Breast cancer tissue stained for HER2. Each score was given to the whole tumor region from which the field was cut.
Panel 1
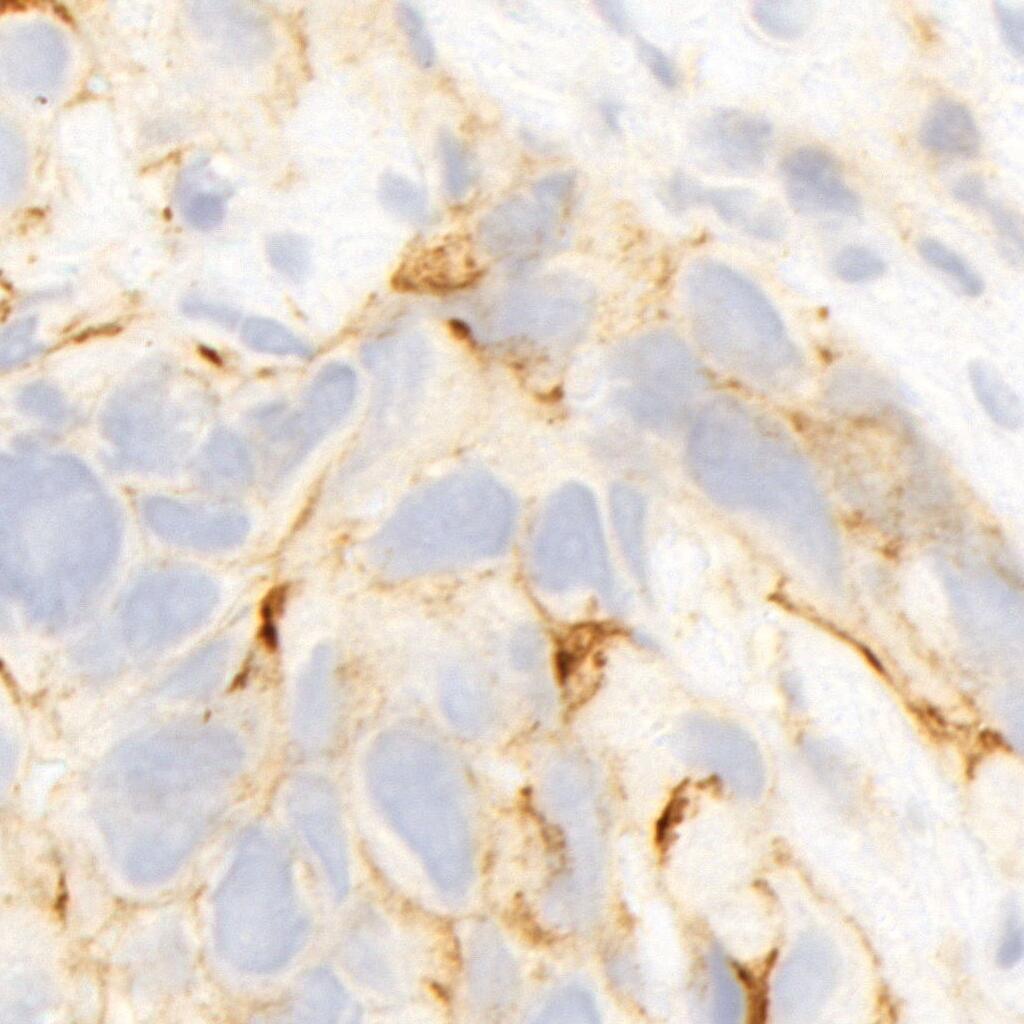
The region scores 1+, which is negative.
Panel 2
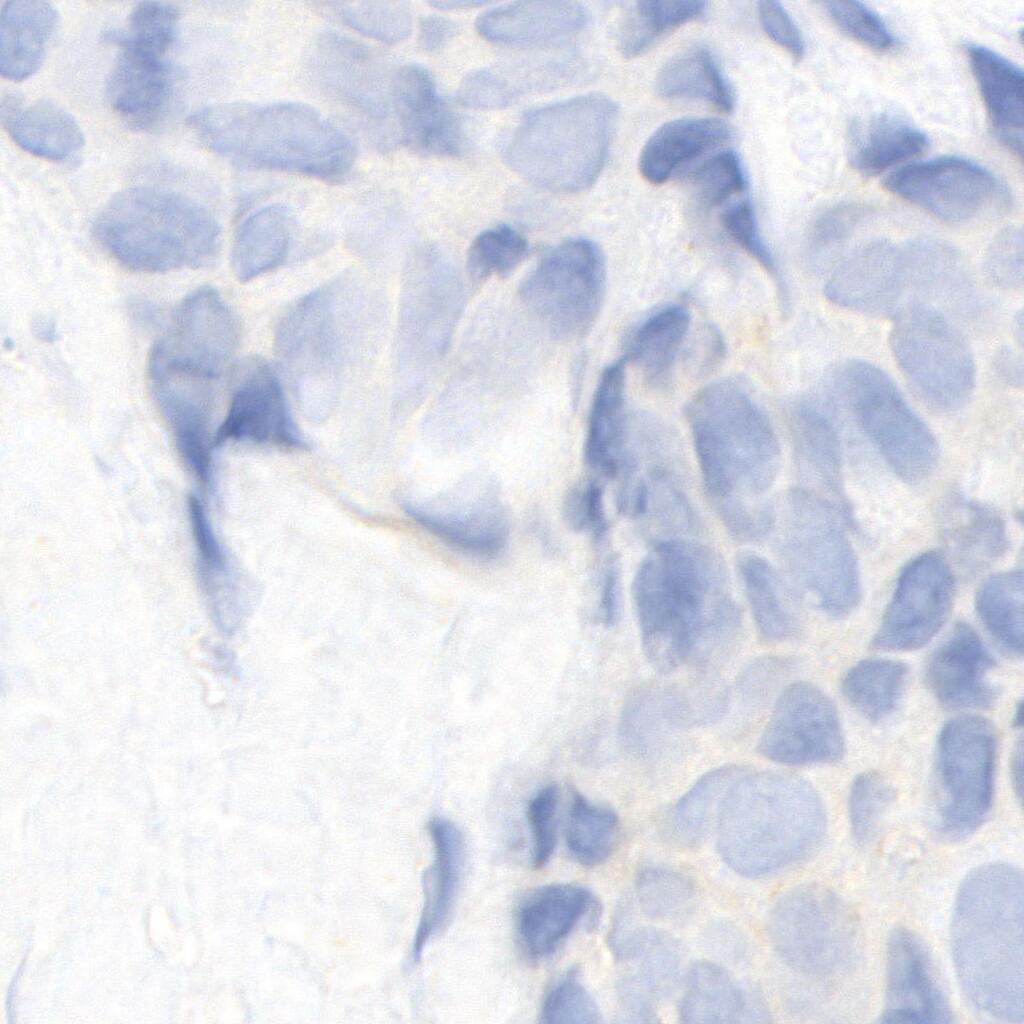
The region is negative for HER2 by immunohistochemistry (score 0).
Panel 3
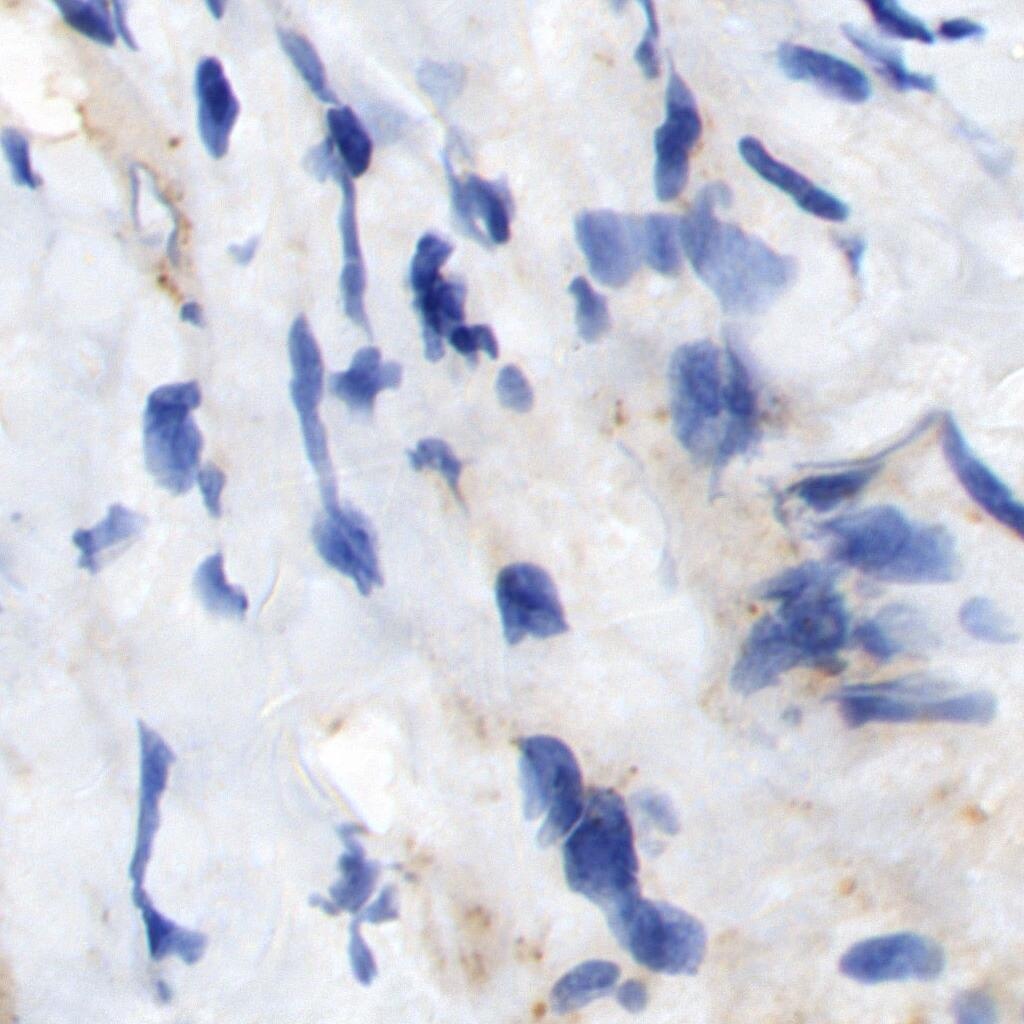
HER2 score of the region: 0, negative.
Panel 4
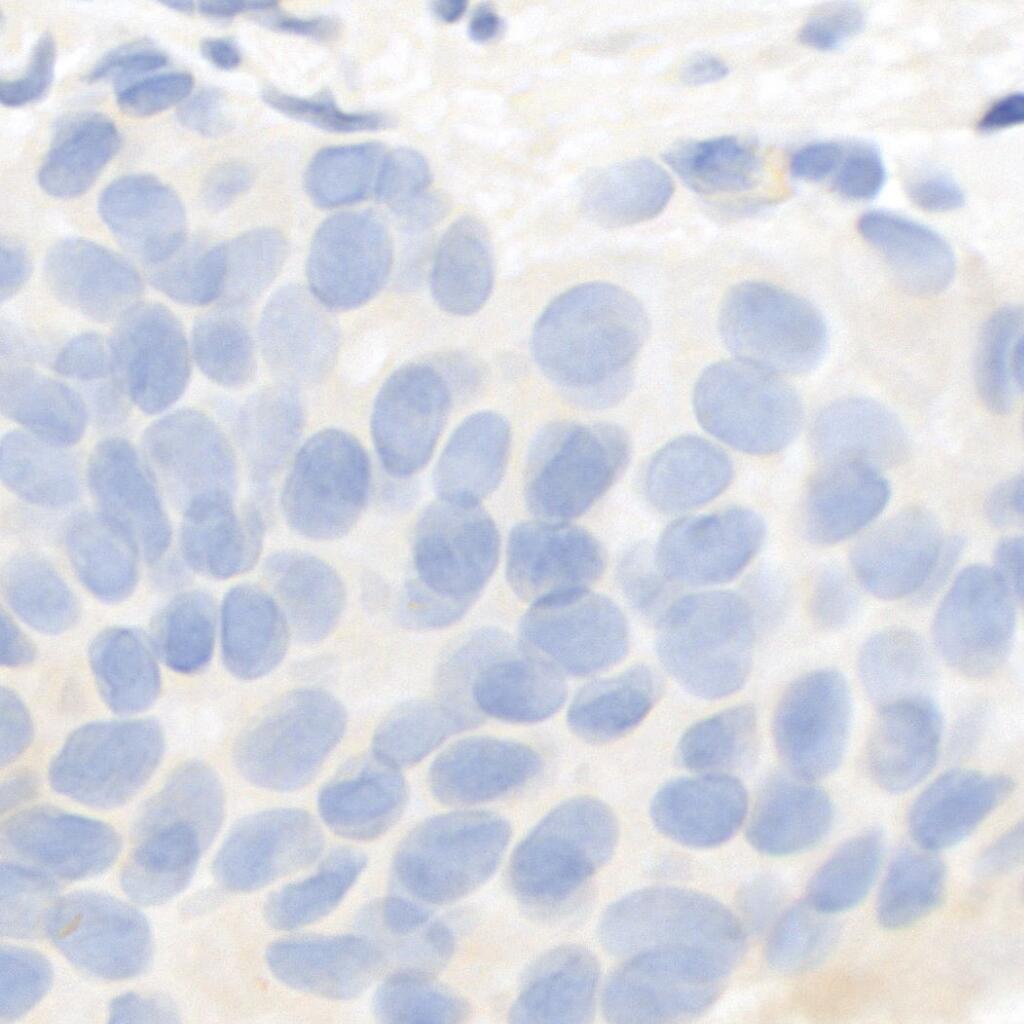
HER2 score of the region: 0, negative.